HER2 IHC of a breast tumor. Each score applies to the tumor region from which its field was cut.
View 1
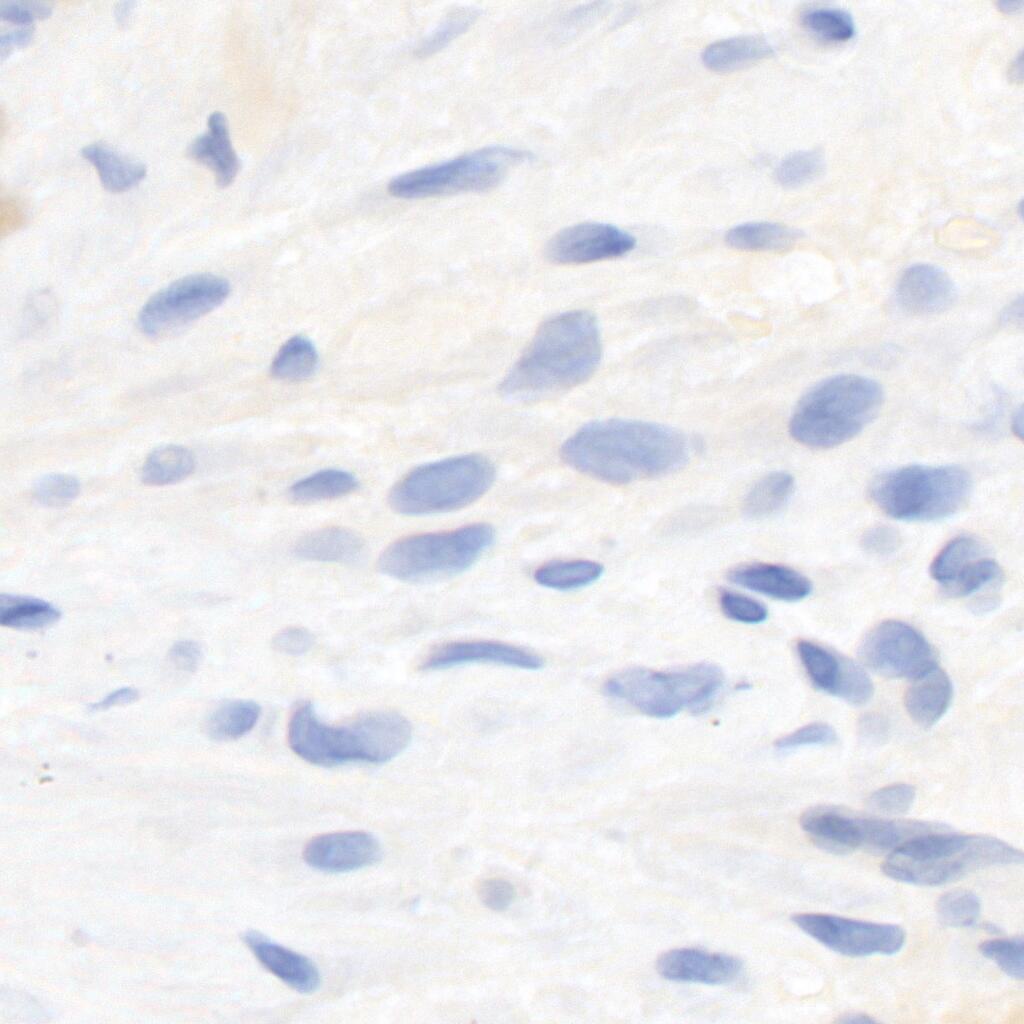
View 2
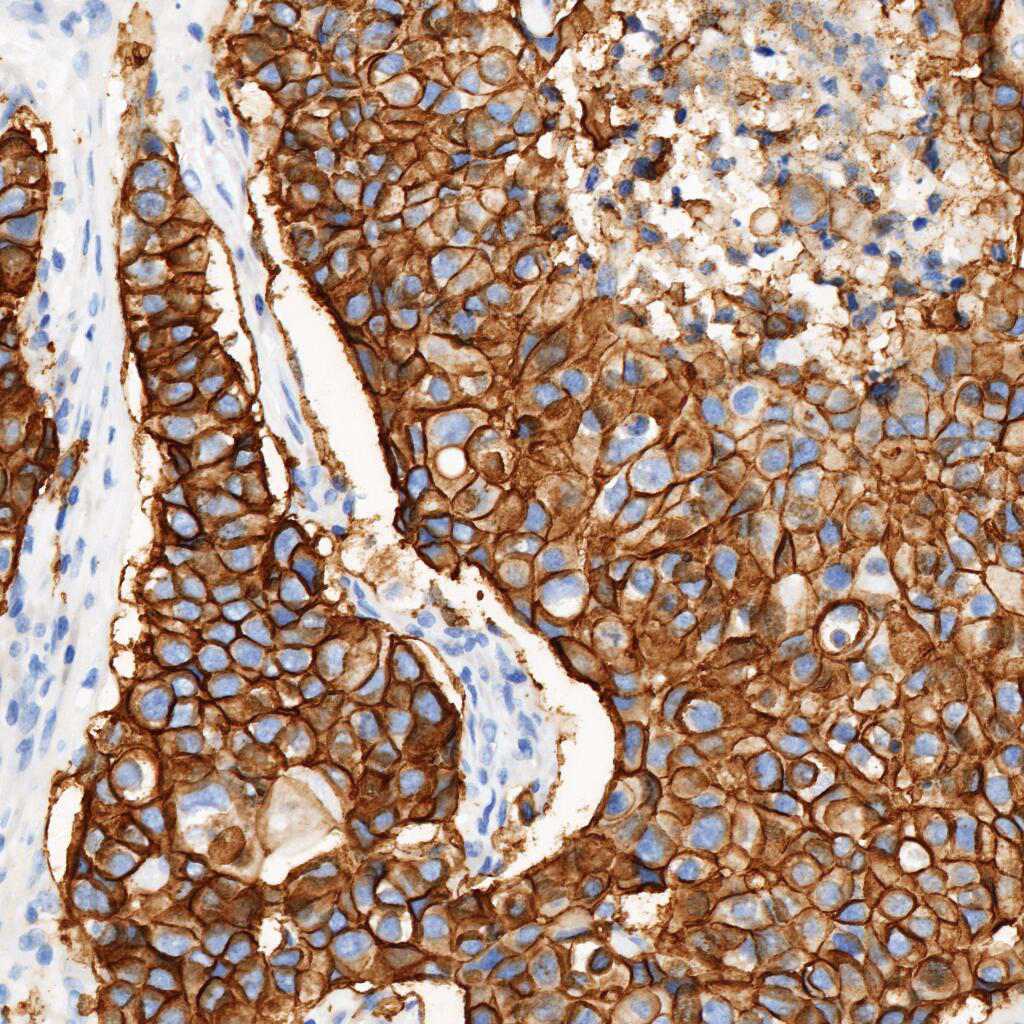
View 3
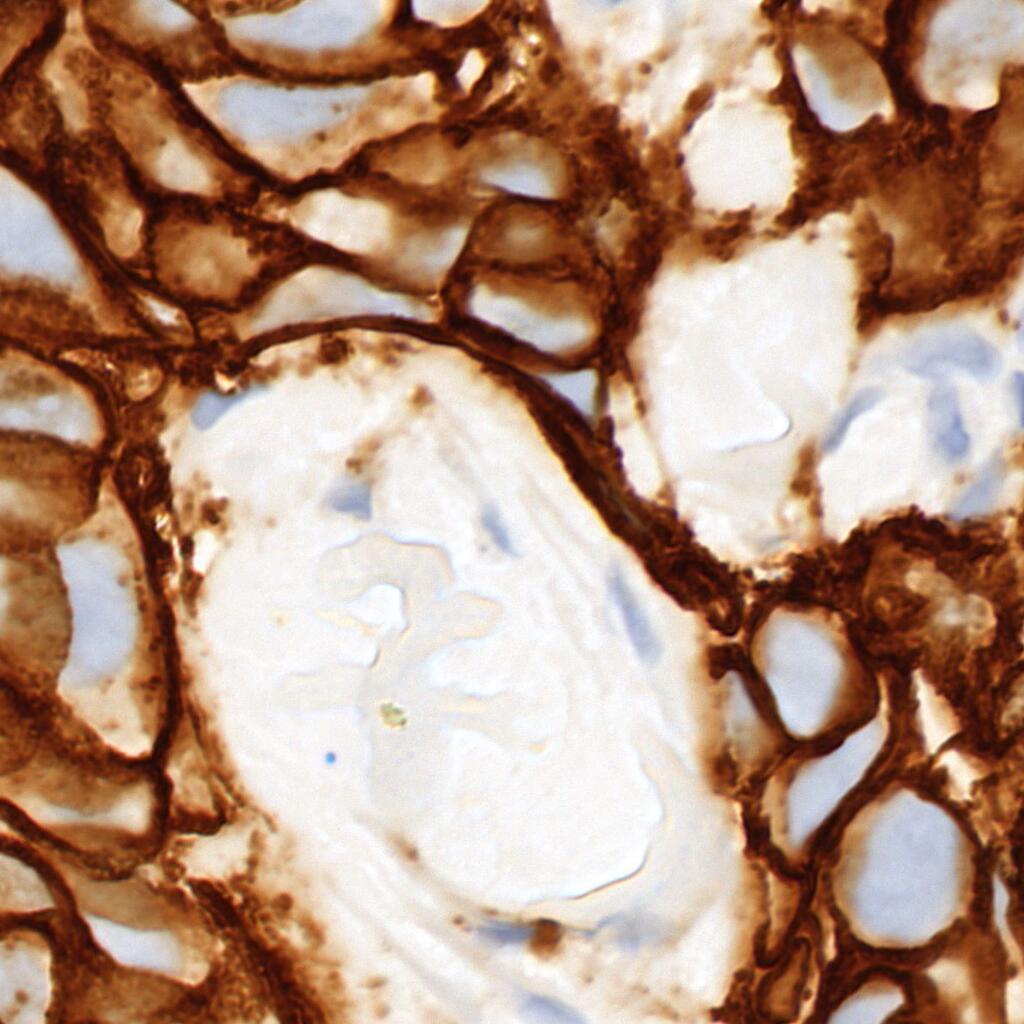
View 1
HER2 score of the region: 0 (negative).
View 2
IHC score of the tumor region: 3+, positive.
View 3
Region's HER2 IHC score: 3+, positive. This score means intense, complete circumferential membrane staining in over 10% of tumor cells.